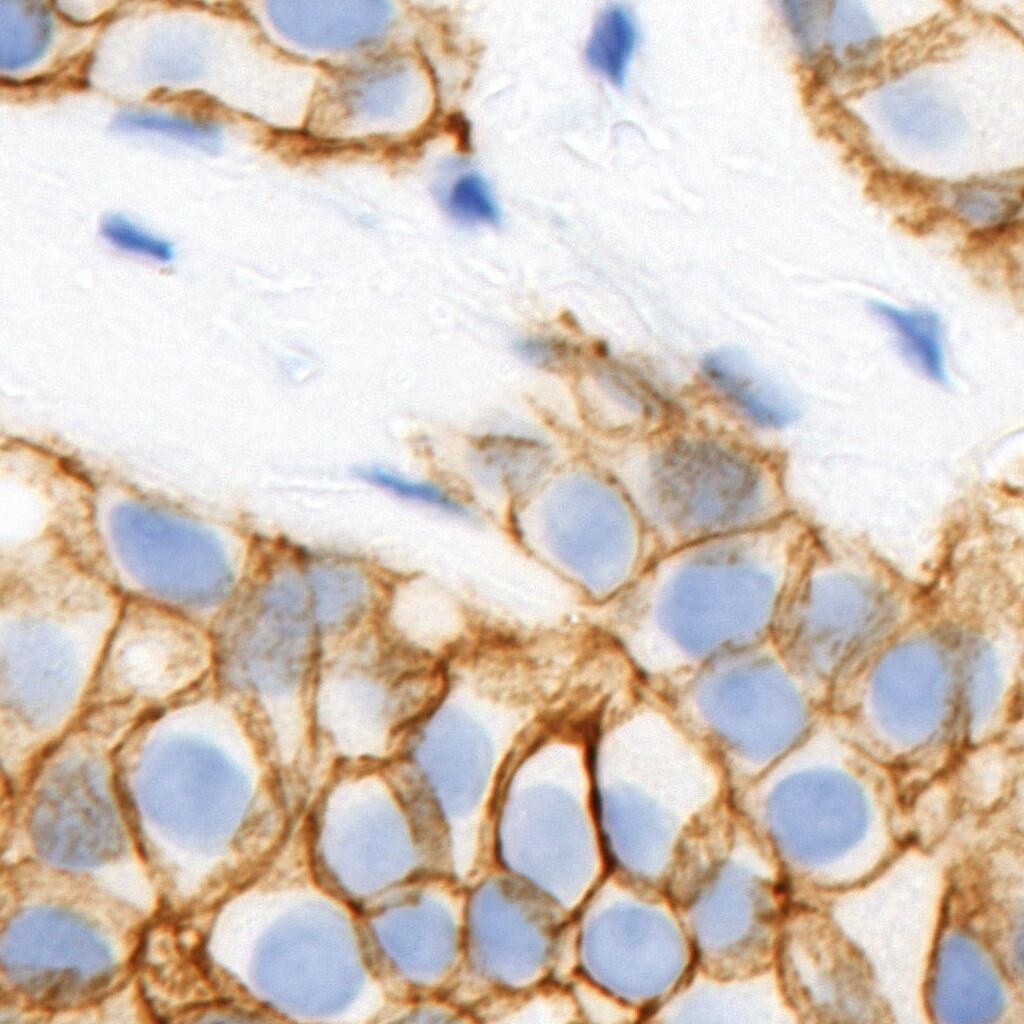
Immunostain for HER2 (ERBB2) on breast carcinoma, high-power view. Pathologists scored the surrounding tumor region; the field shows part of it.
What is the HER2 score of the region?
HER2 score of the region: 2+ (equivocal).